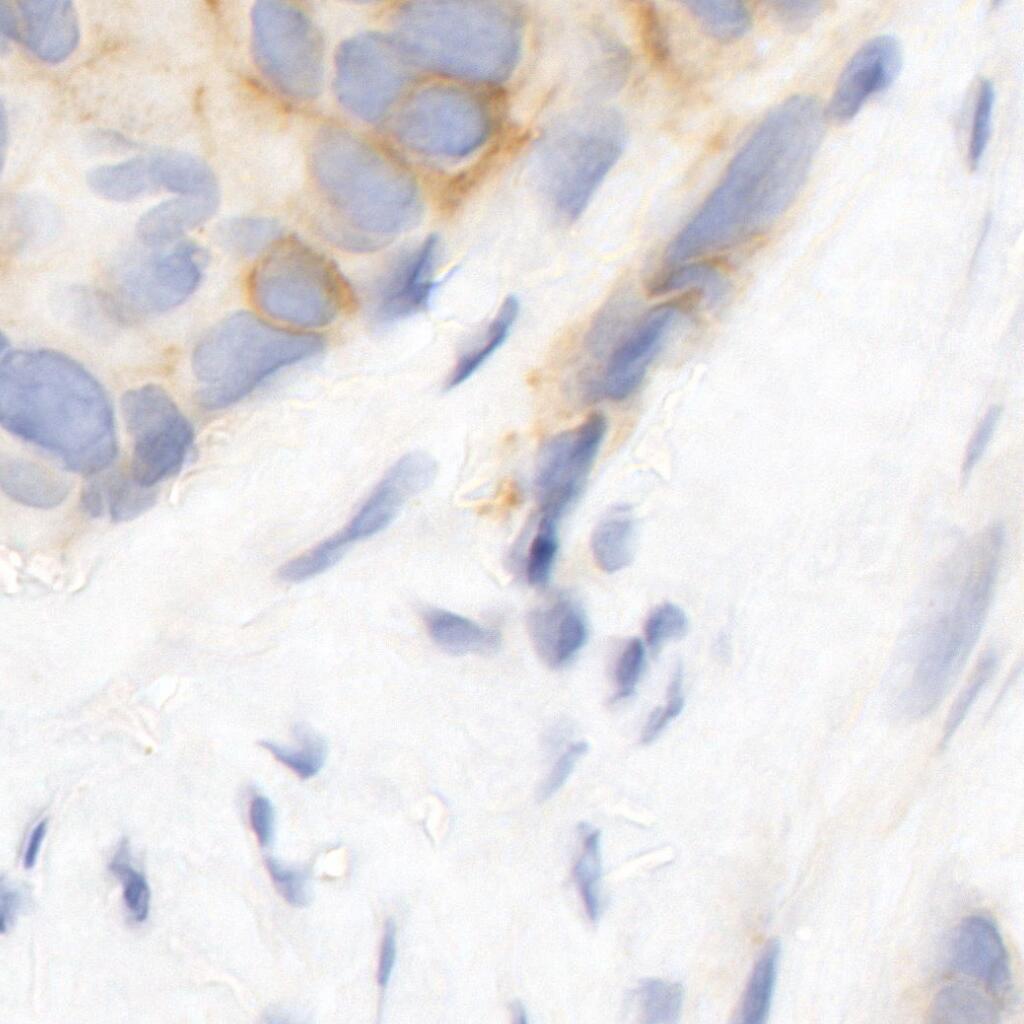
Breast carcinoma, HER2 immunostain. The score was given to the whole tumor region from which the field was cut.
HER2 score of the region: 1+ (negative).